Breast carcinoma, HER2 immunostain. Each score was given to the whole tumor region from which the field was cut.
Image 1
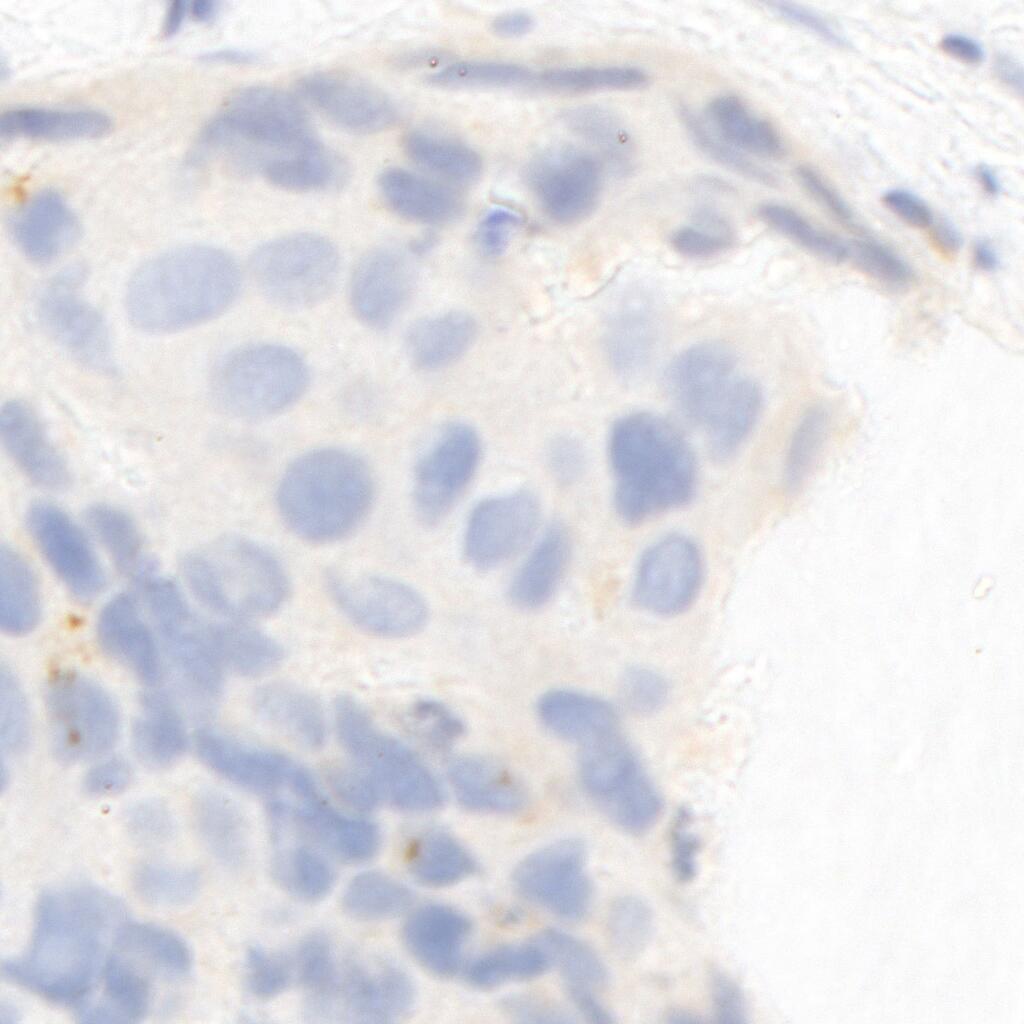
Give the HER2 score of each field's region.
IHC score of the tumor region: 0, negative.
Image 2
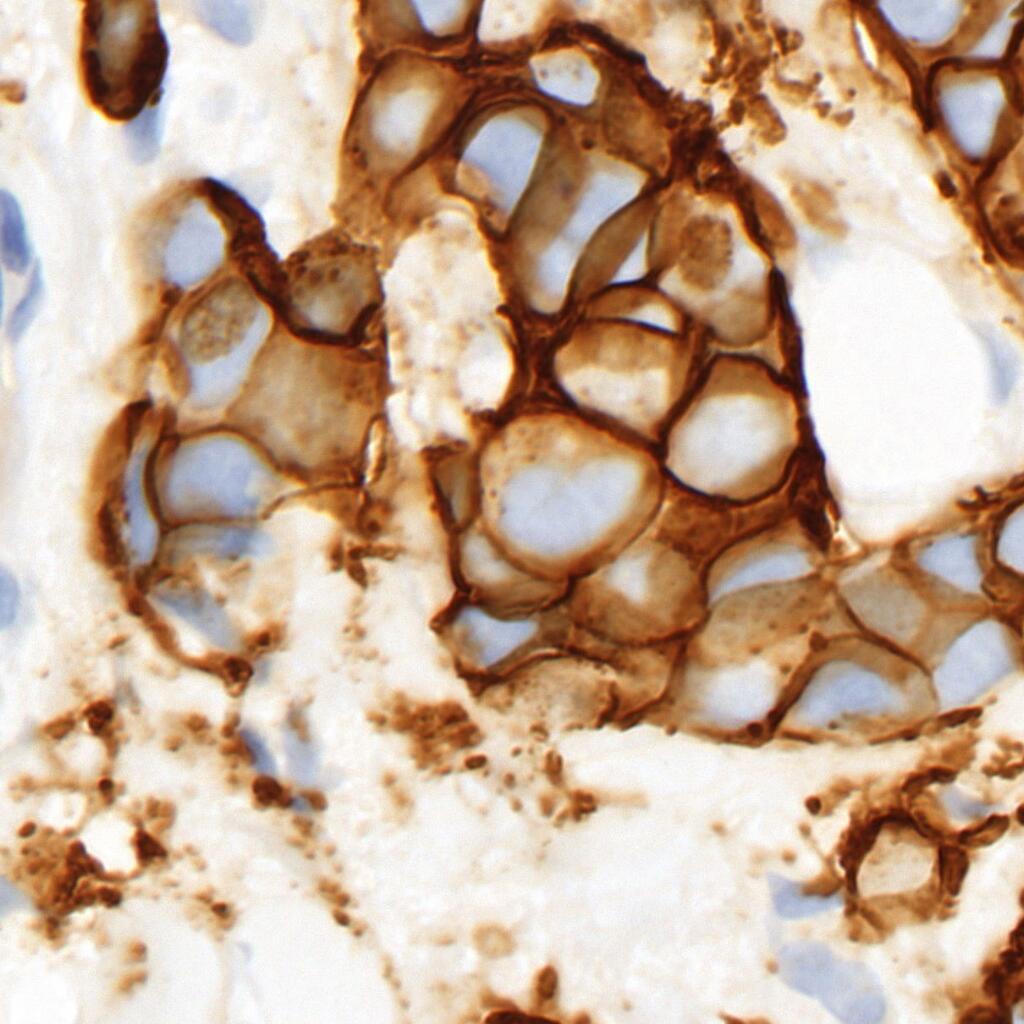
The region scores 3+, a score defined as strong, complete circumferential membrane staining in more than 10% of tumor cells. The result is positive.
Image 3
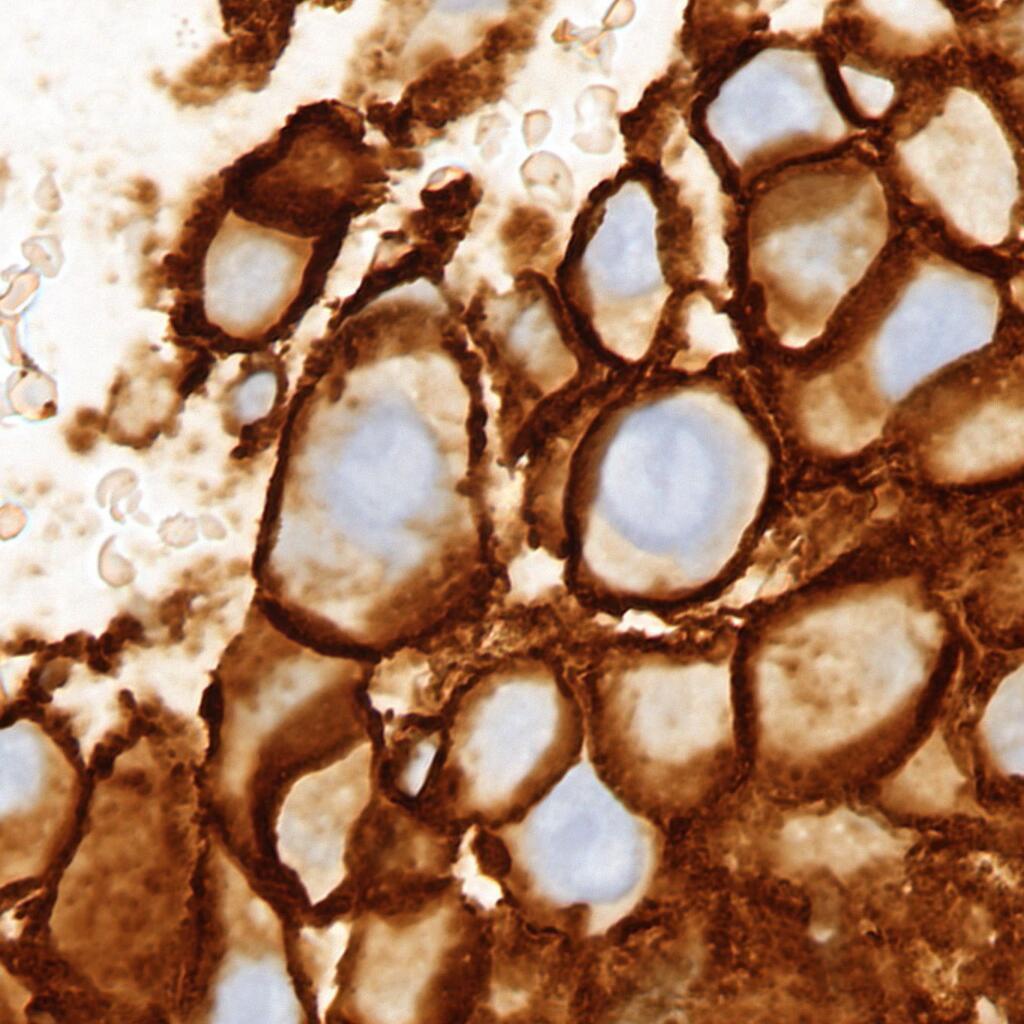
The region scores 3+, a score defined as strong, complete circumferential membrane staining in more than 10% of tumor cells. The result is positive.